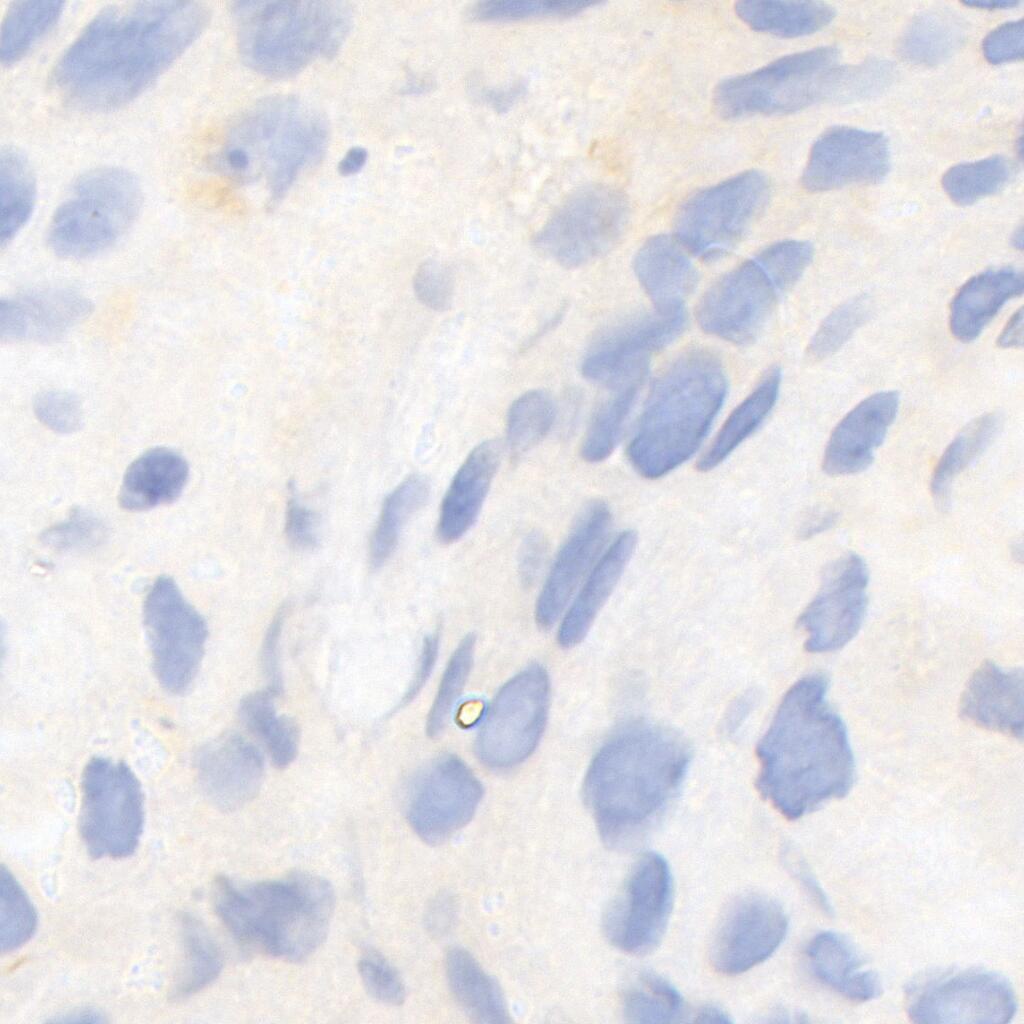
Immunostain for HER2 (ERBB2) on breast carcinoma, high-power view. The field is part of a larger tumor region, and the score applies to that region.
IHC score of the tumor region: 0, negative.